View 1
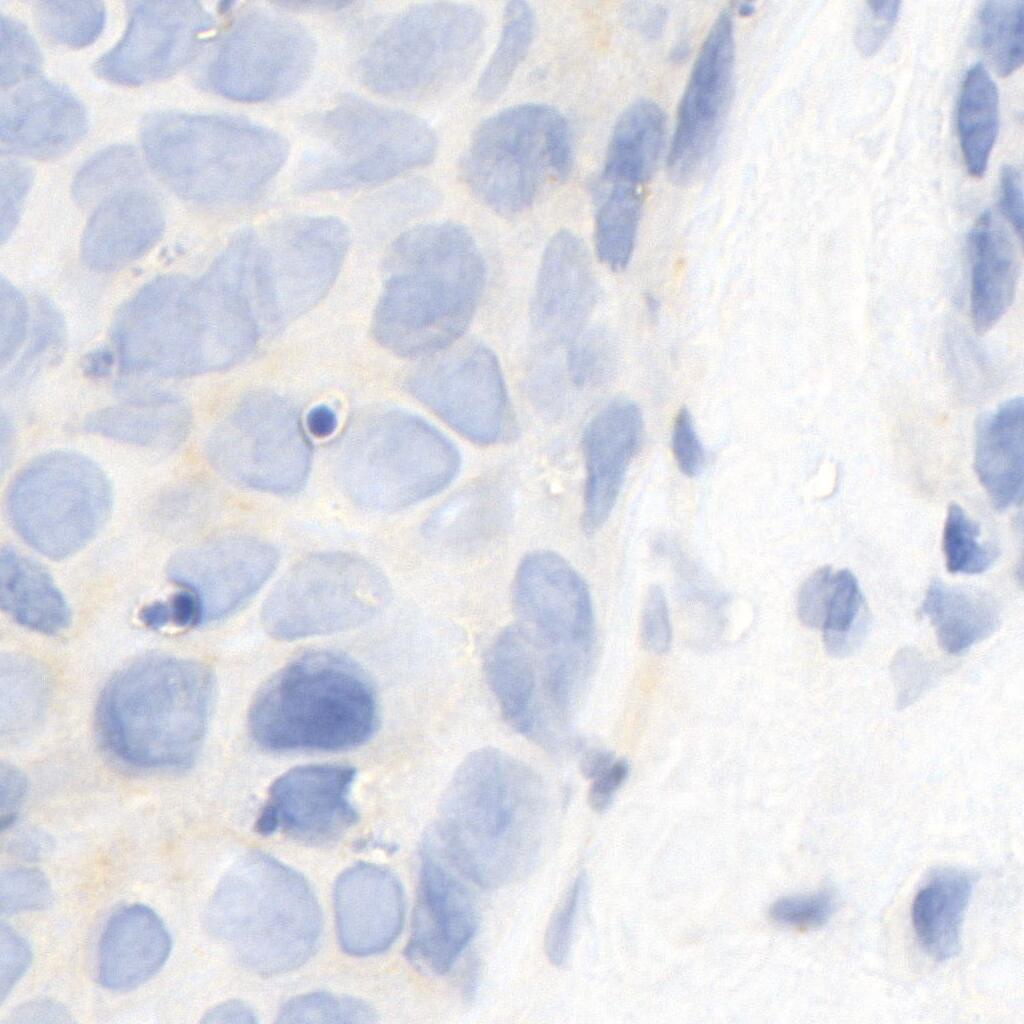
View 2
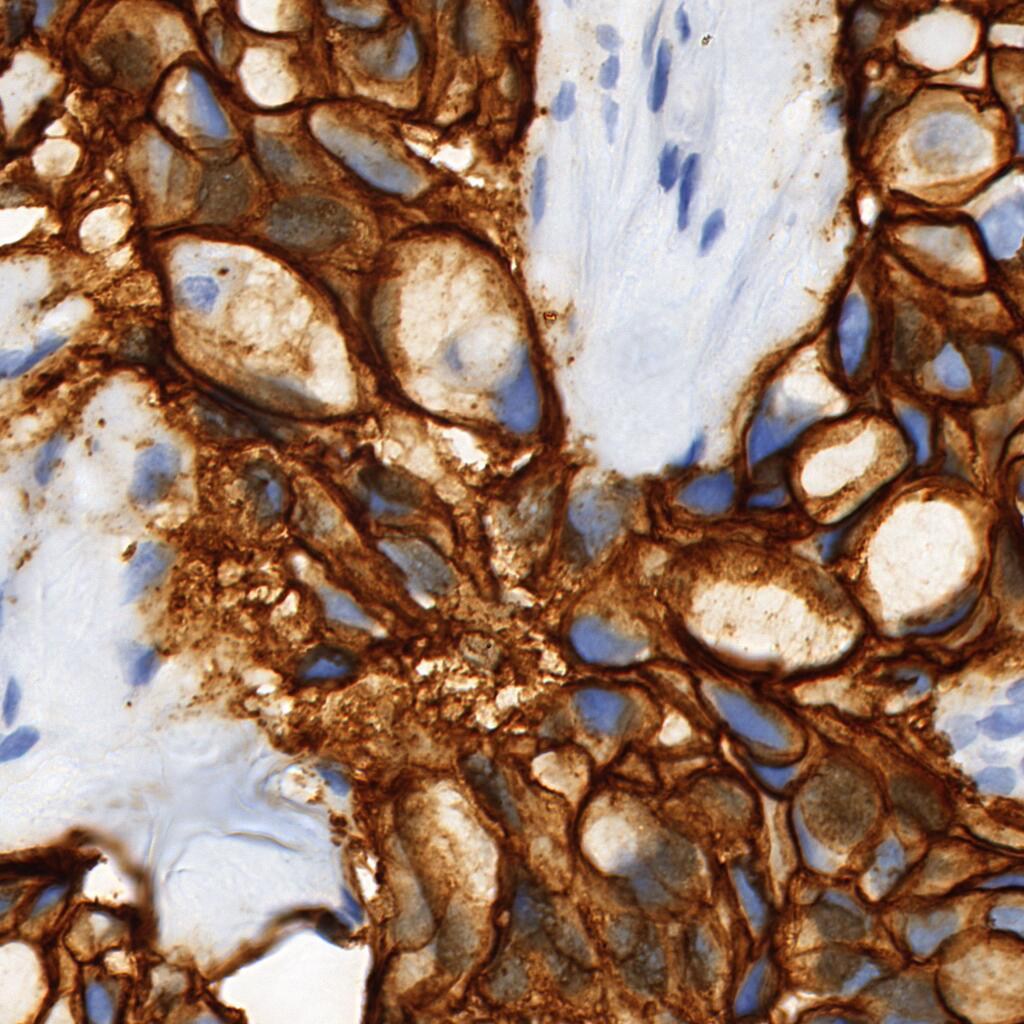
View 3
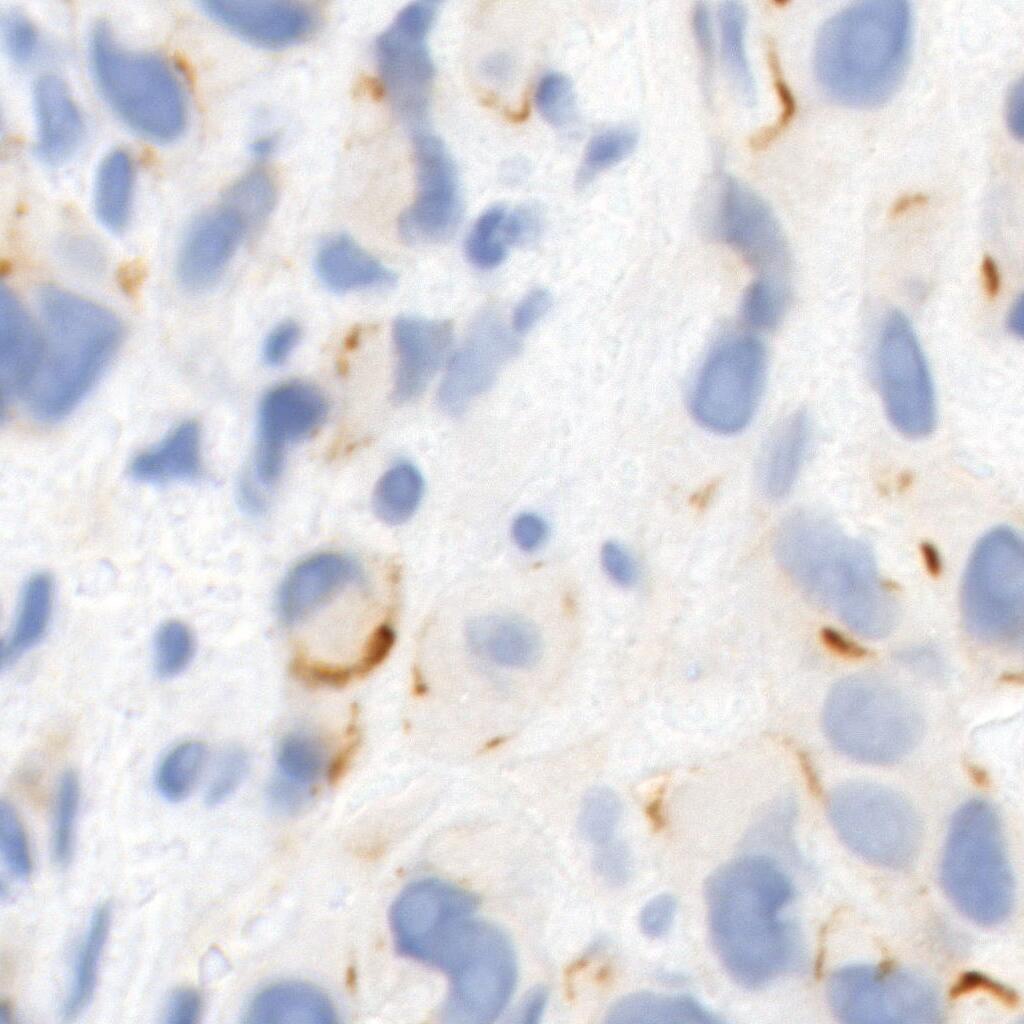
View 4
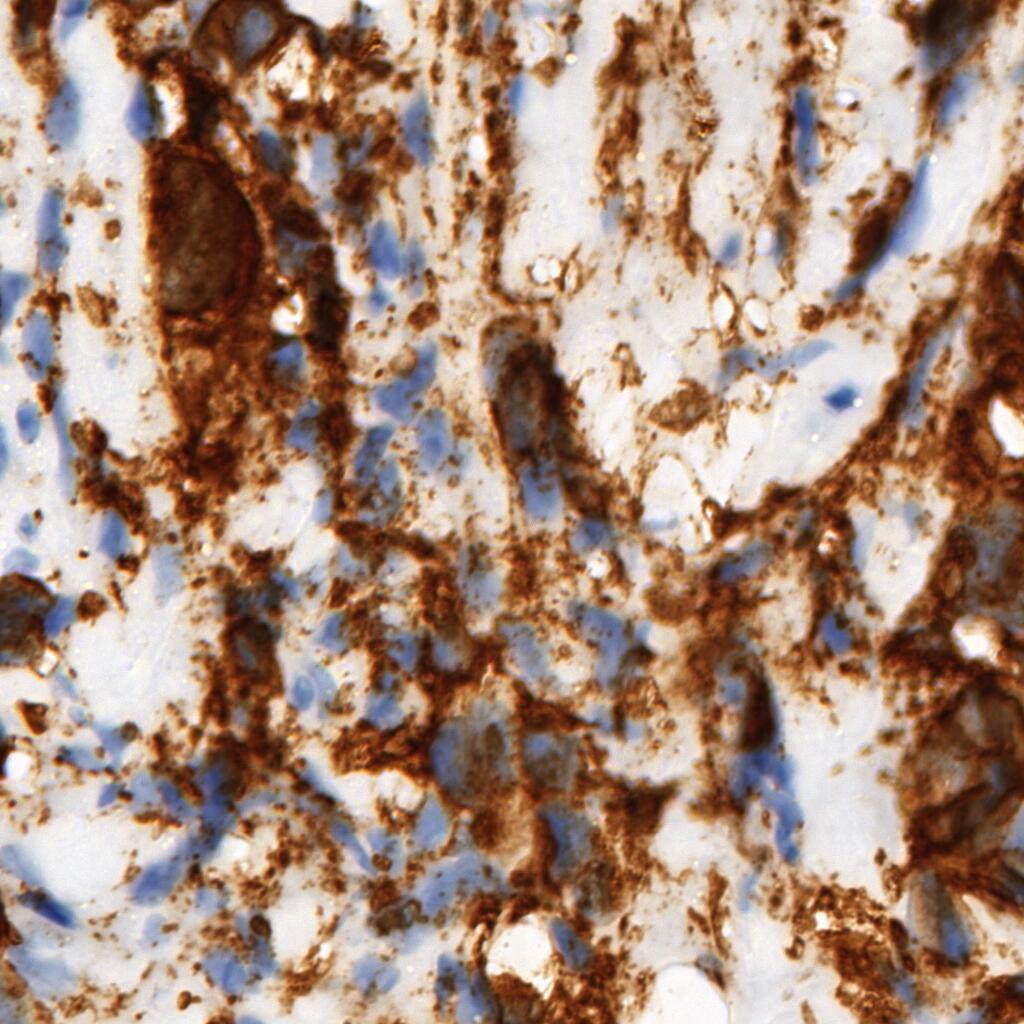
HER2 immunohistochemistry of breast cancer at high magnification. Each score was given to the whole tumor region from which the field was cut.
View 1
{"region_her2_score": "0", "interpretation": "negative"}
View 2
{"region_her2_score": "3+", "interpretation": "positive"}
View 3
{"region_her2_score": "1+", "interpretation": "negative"}
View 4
{"region_her2_score": "3+", "interpretation": "positive"}